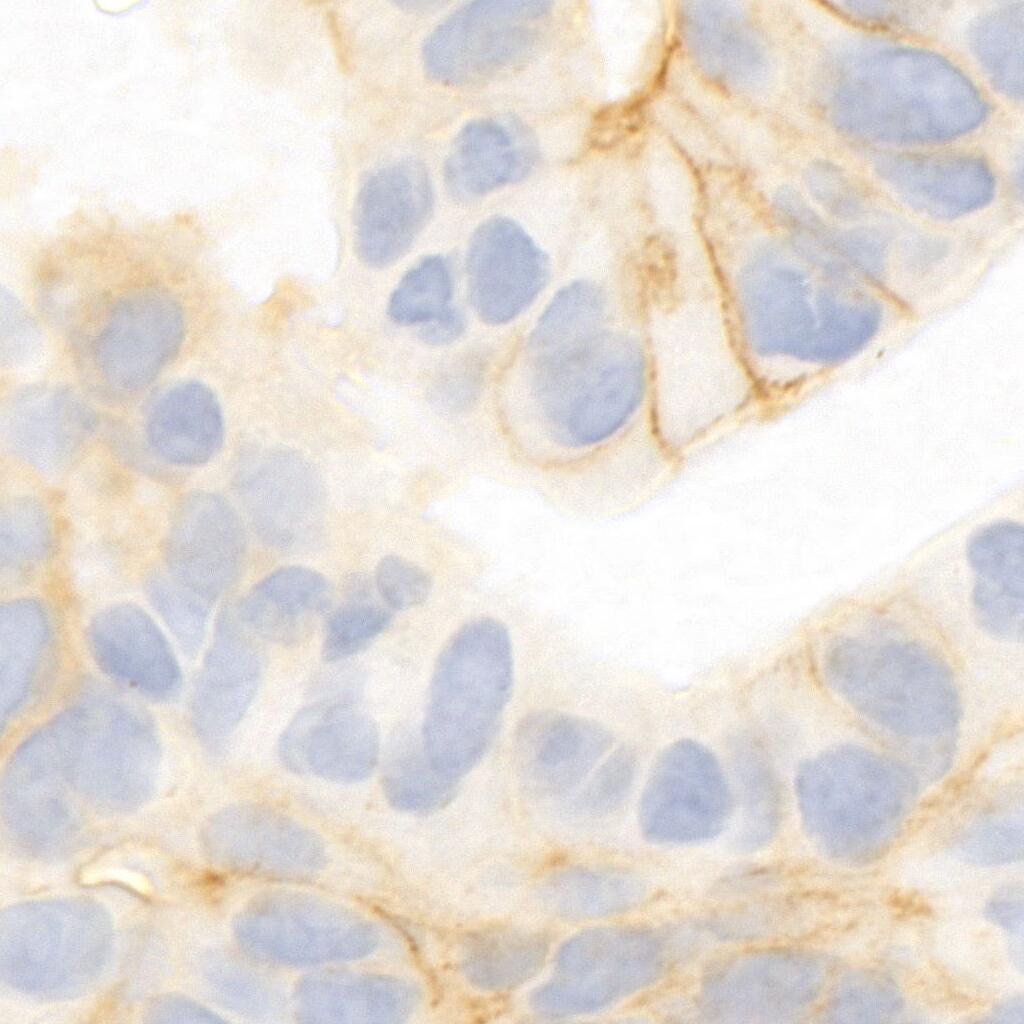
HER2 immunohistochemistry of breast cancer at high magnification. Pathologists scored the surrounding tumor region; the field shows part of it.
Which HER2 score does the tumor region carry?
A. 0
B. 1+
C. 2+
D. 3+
B. 1+